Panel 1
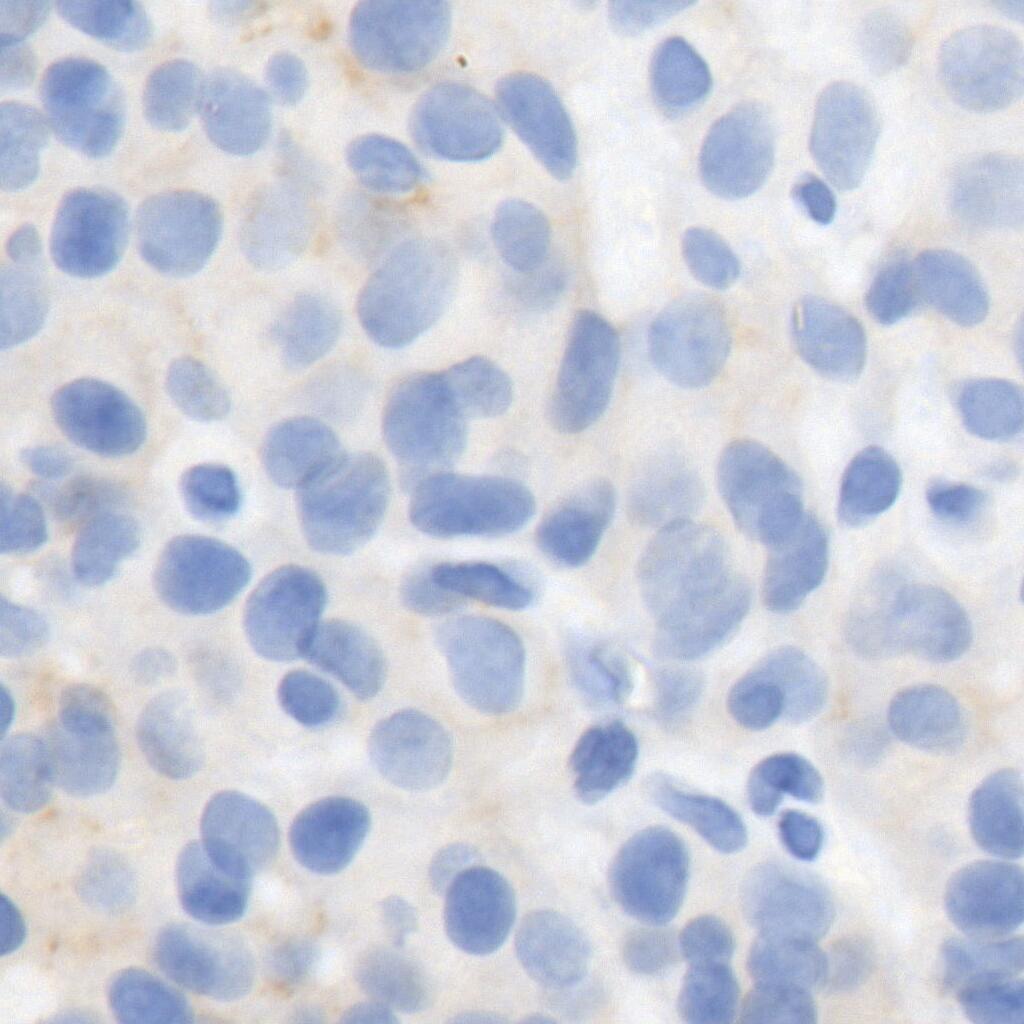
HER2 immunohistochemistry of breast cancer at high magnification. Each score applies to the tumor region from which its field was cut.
Region's HER2 IHC score: 0, negative.
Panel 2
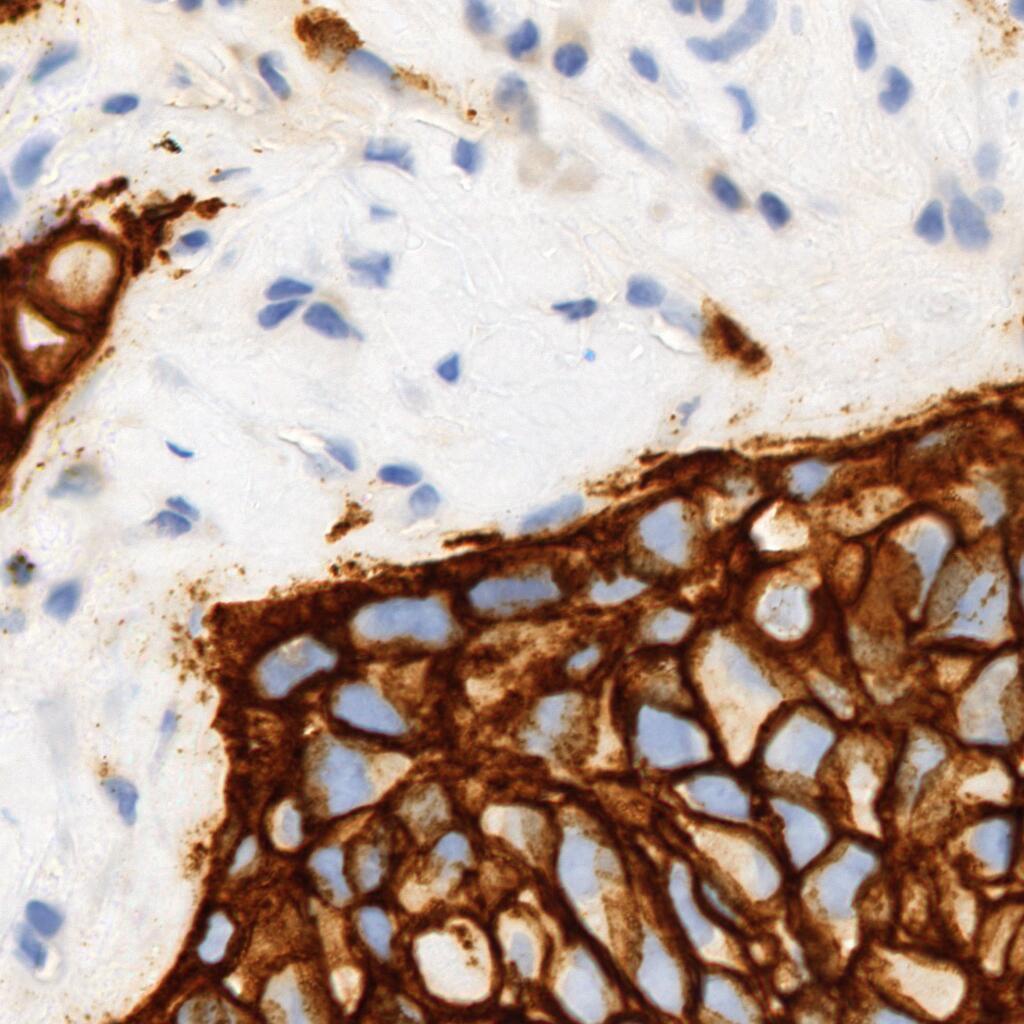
IHC score of the tumor region: 3+, positive.
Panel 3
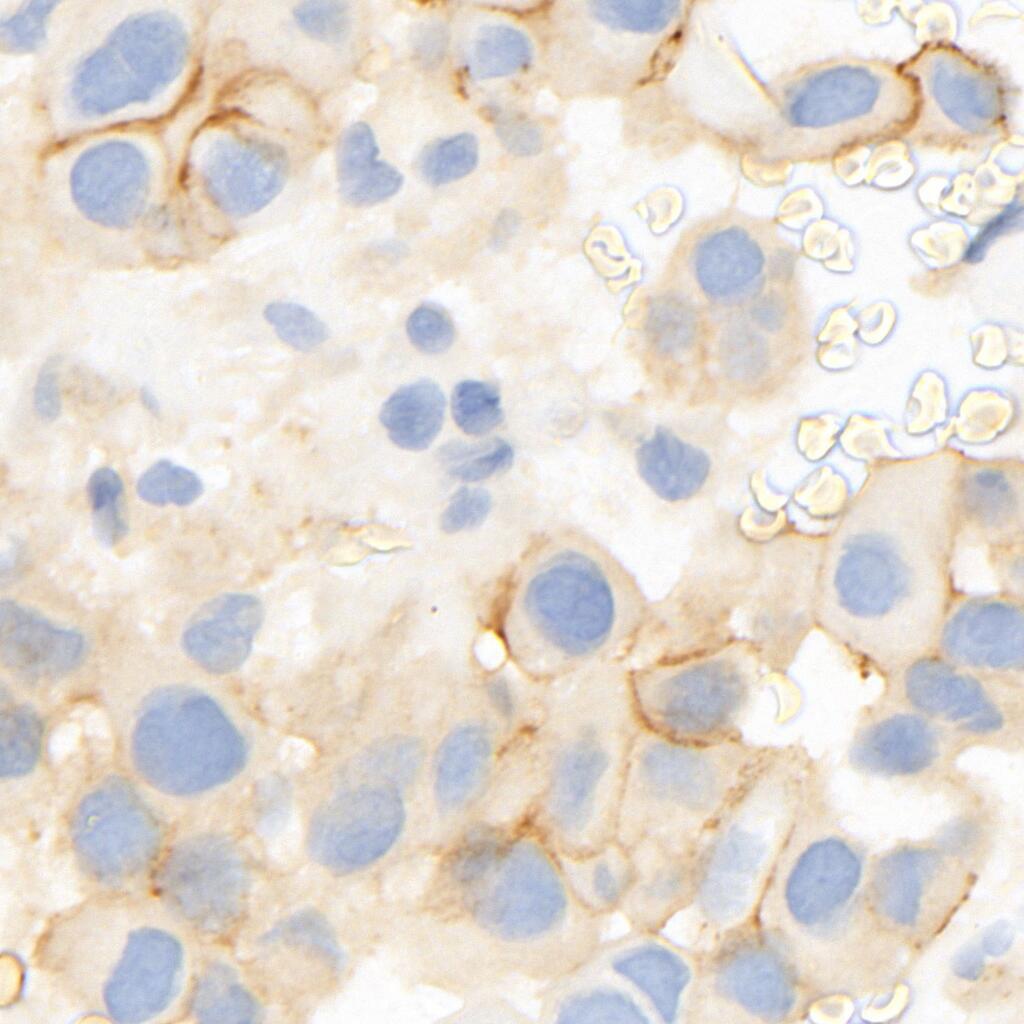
The region is negative for HER2 by immunohistochemistry (score 1+).
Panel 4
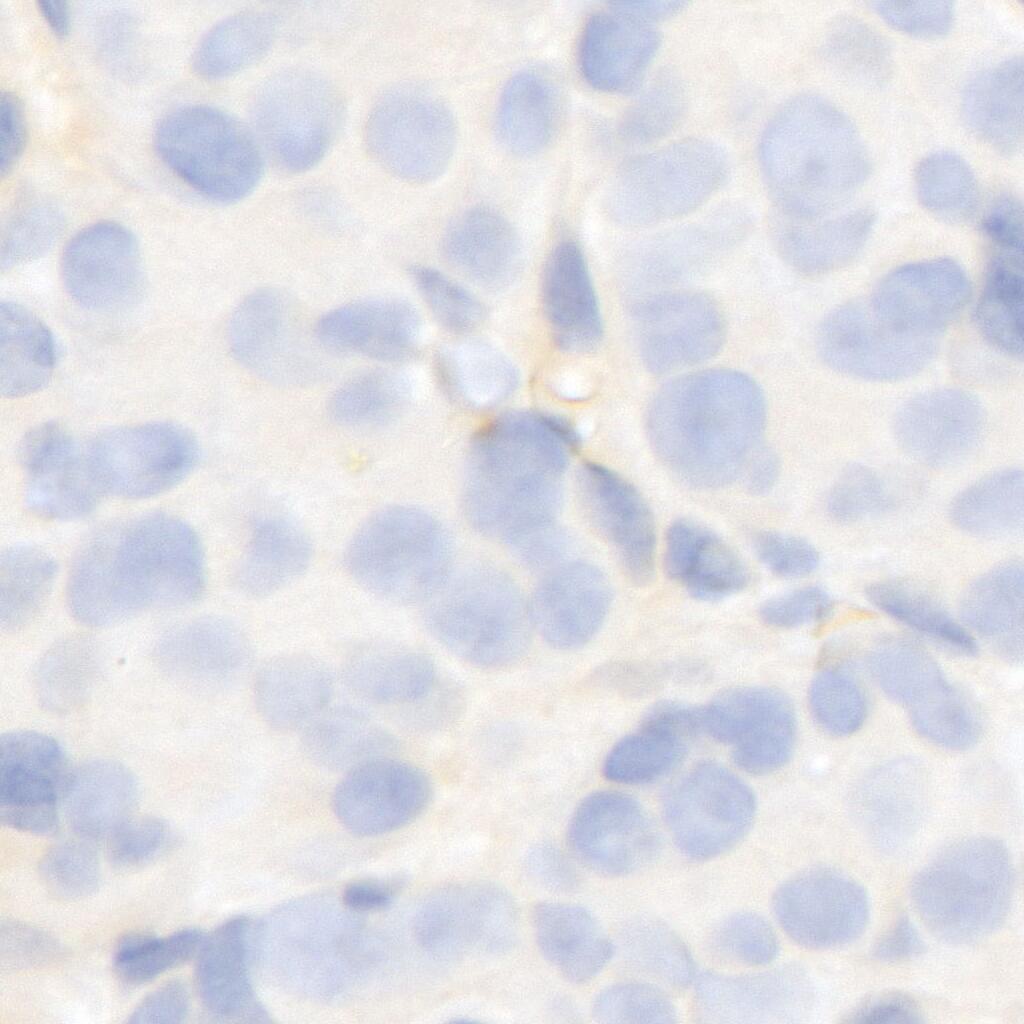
IHC score of the tumor region: 0, negative.